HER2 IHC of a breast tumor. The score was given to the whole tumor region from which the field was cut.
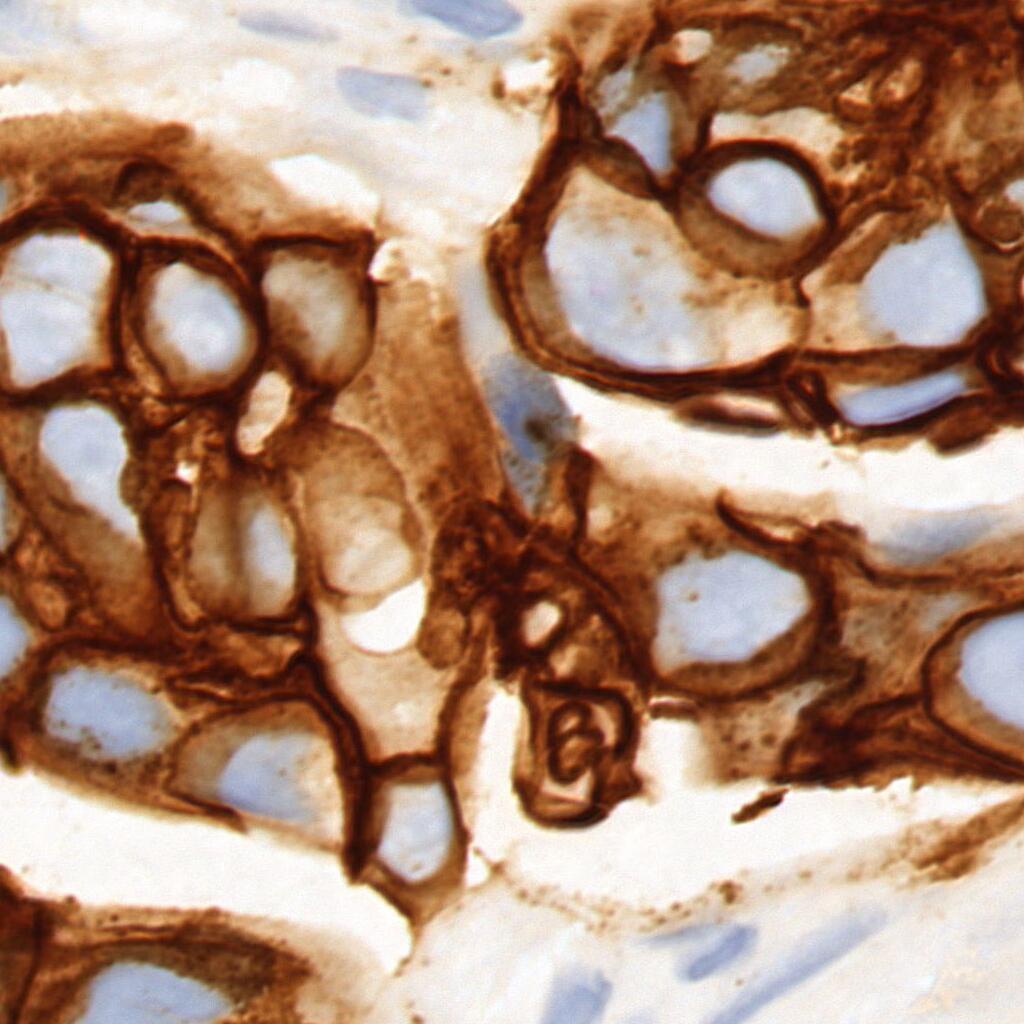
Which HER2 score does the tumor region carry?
HER2 score of the region: 3+, positive. This score means intense, complete circumferential membrane staining in over 10% of tumor cells. A patient's HER2 score is read over the whole tumor, not one field.